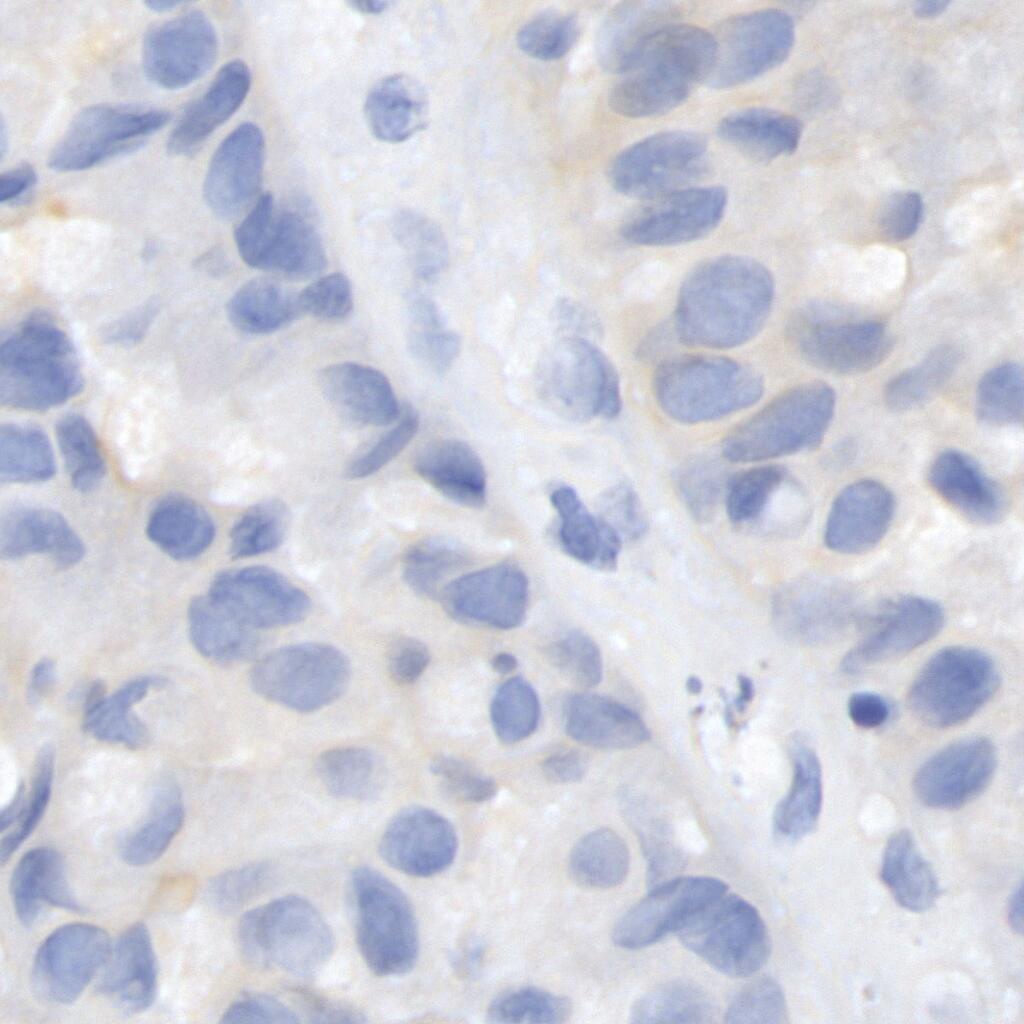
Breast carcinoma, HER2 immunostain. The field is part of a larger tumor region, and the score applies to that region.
IHC score of the tumor region: 0
Interpretation: negative